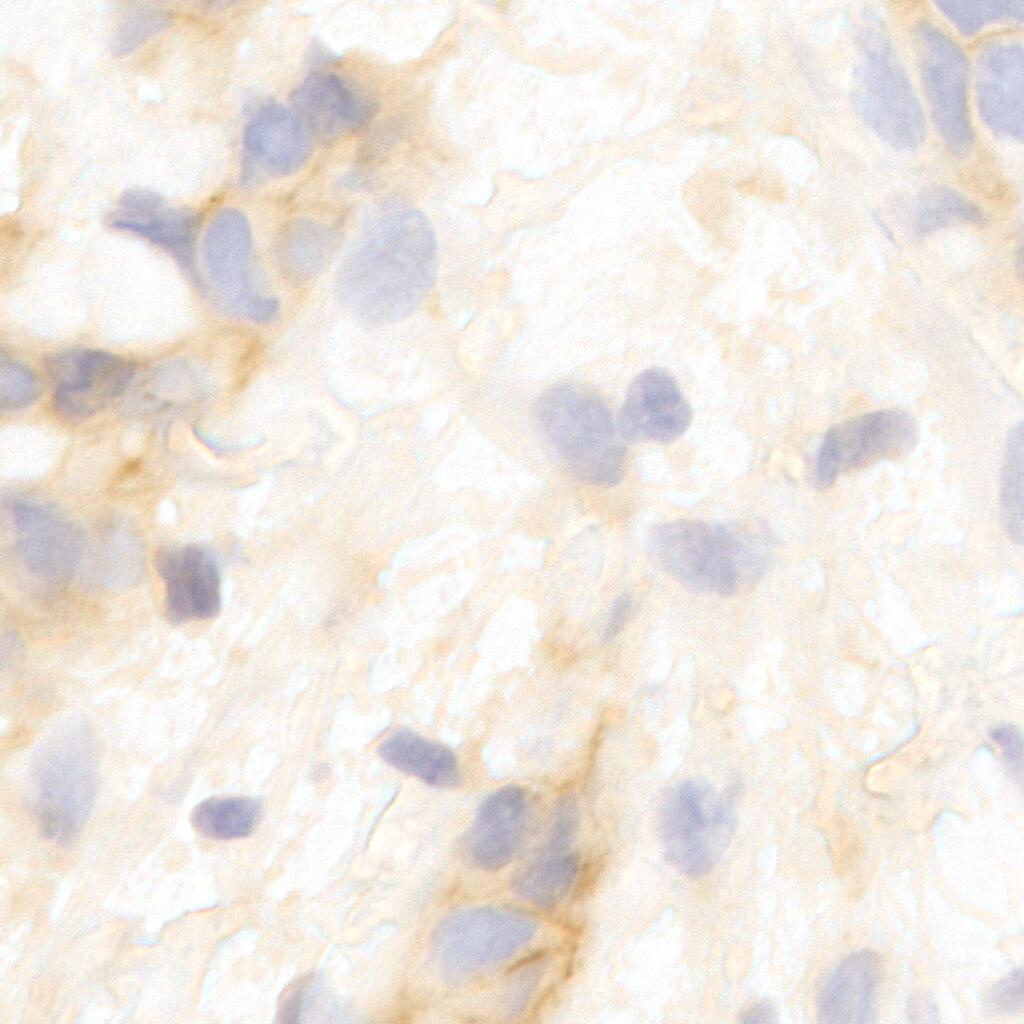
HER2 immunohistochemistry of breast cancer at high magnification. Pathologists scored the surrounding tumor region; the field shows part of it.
The region scores 1+, which is negative.